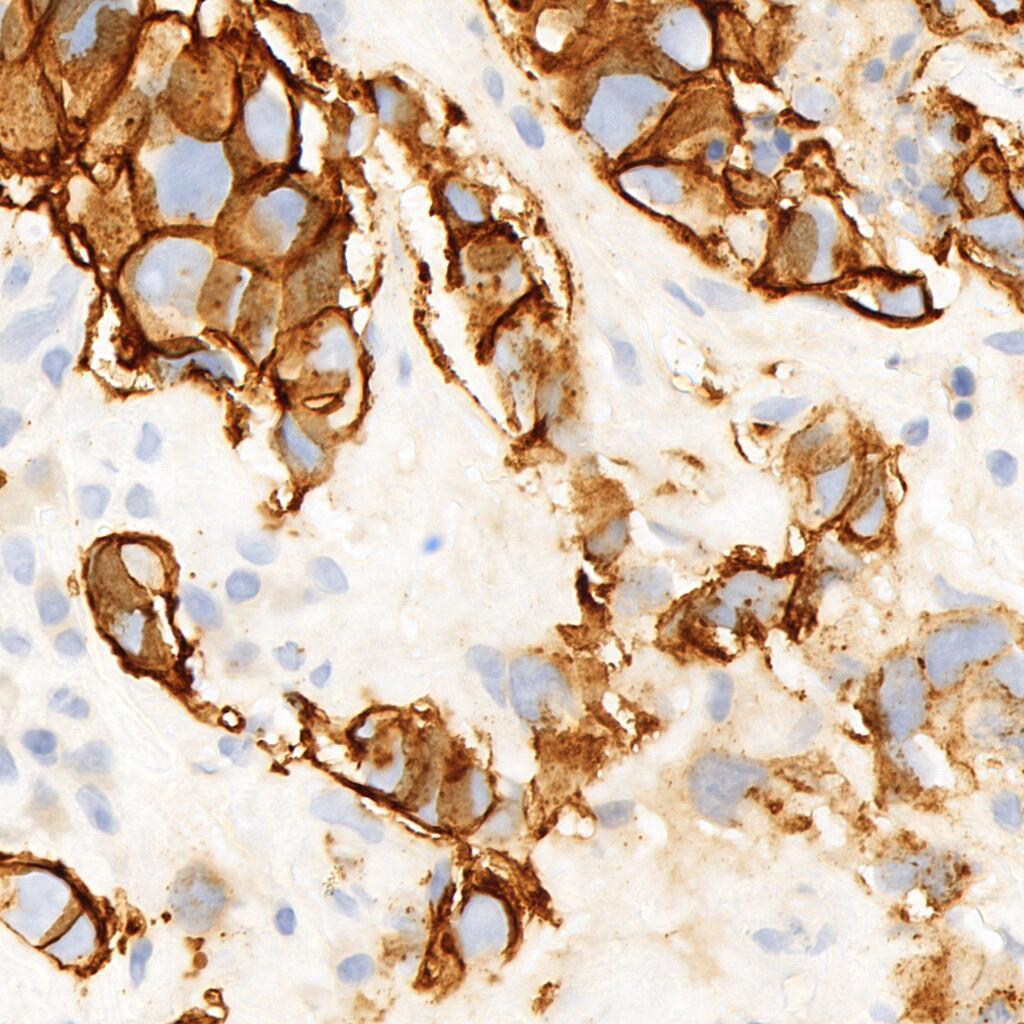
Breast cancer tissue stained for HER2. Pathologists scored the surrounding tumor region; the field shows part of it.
The region is positive for HER2 by immunohistochemistry (score 3+).